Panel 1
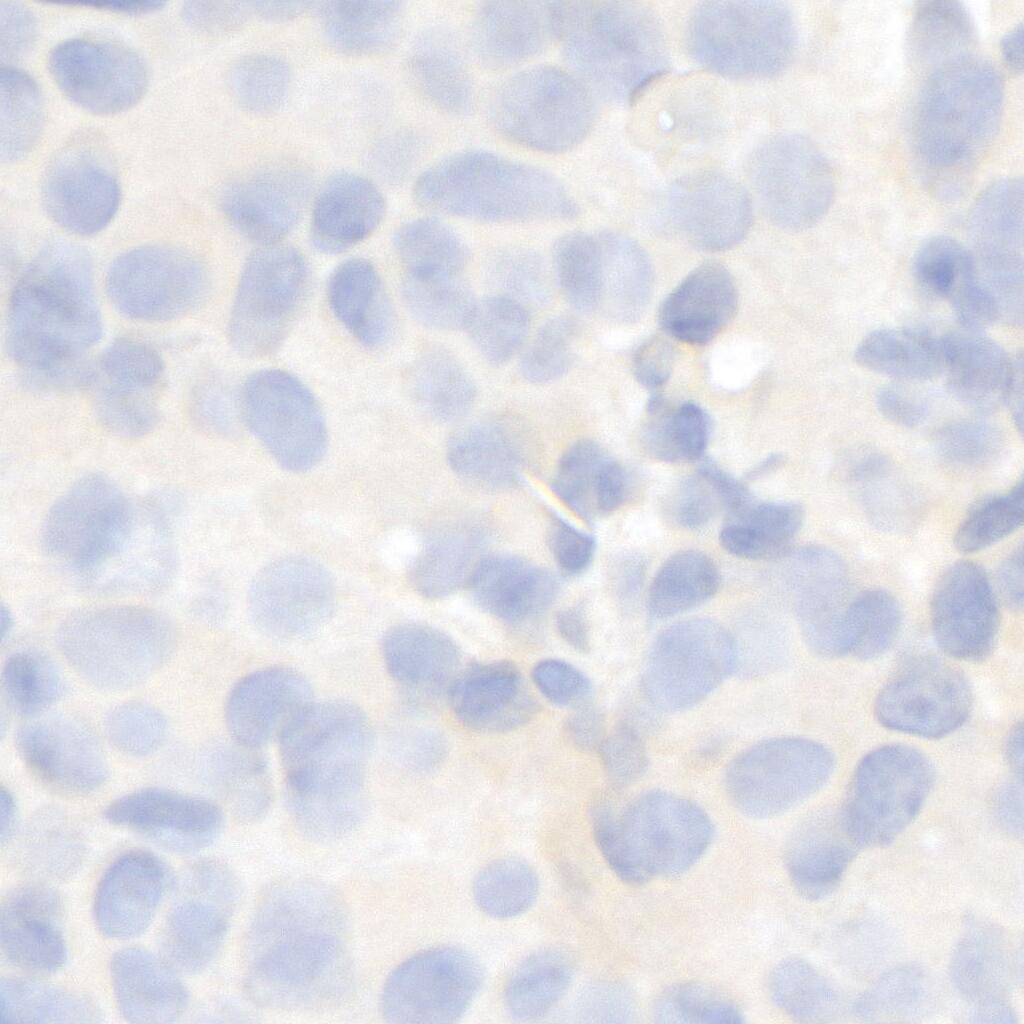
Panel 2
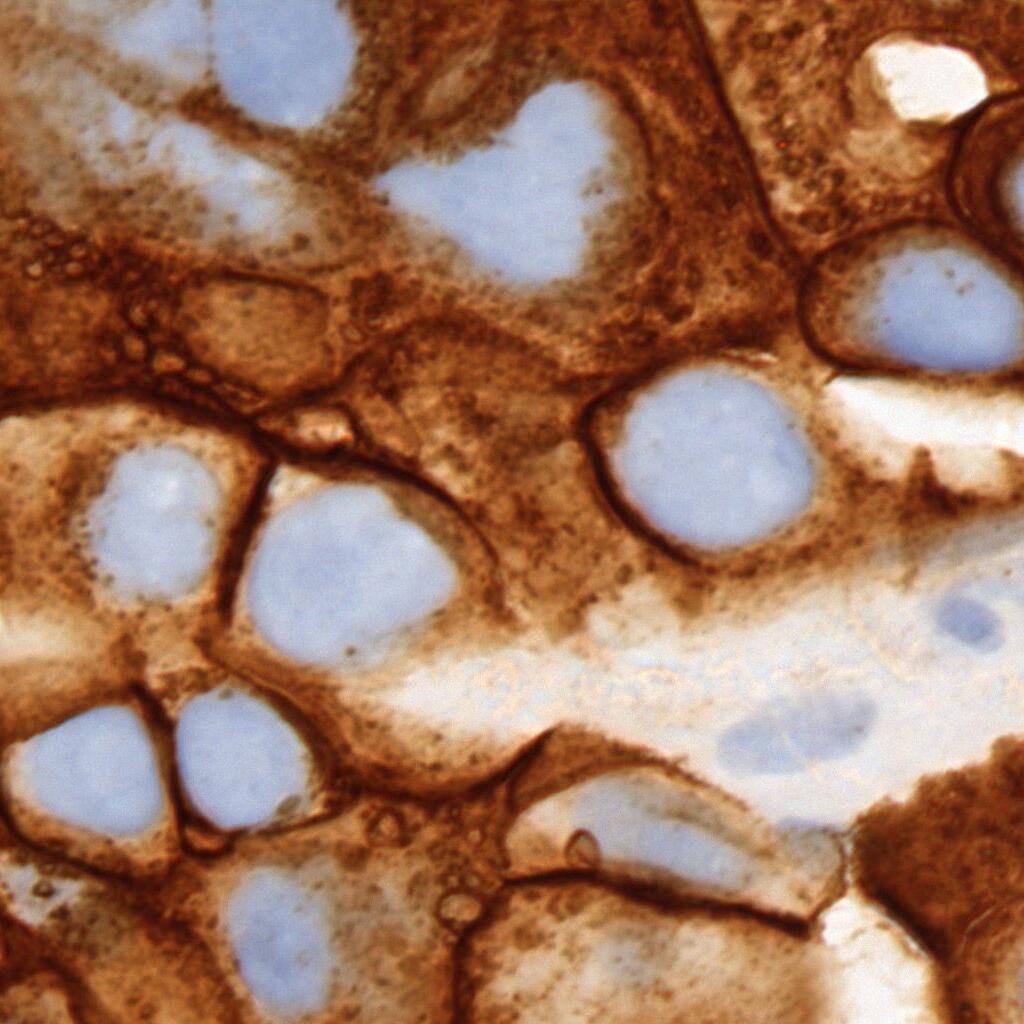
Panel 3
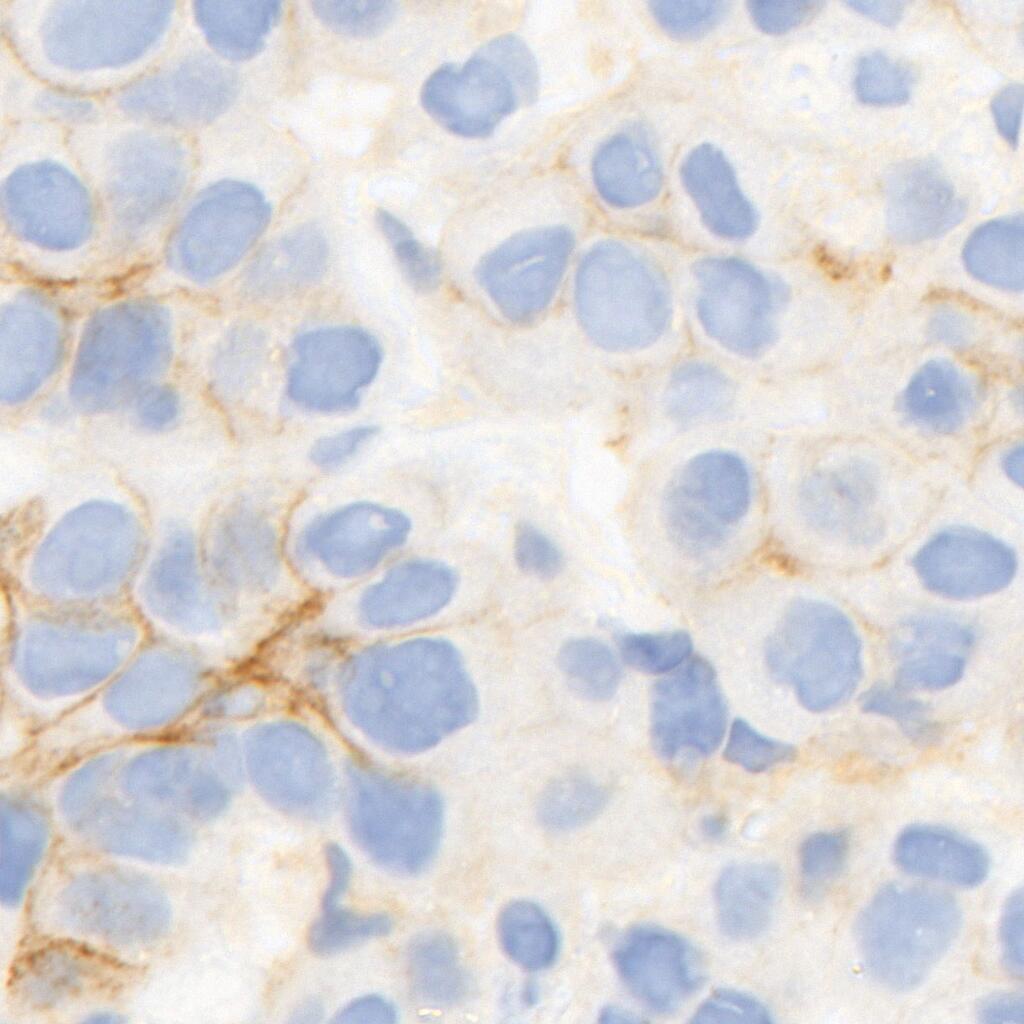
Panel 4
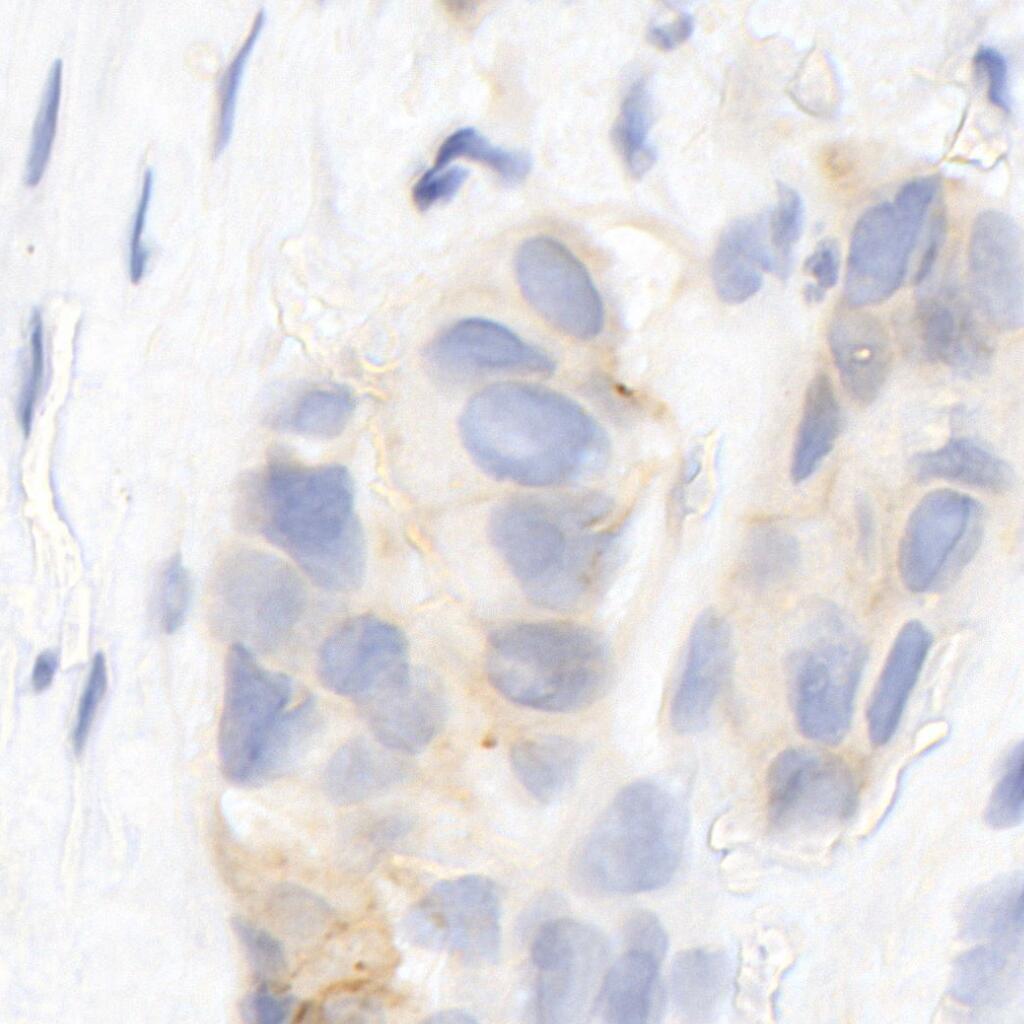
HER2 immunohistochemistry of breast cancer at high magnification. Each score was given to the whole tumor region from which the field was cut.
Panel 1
The region scores 0, which is negative.
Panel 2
IHC score of the tumor region: 3+, positive.
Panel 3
The region scores 1+, which is negative.
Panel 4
The region scores 1+, a score defined as faint or weak, incomplete membrane staining. The result is negative.